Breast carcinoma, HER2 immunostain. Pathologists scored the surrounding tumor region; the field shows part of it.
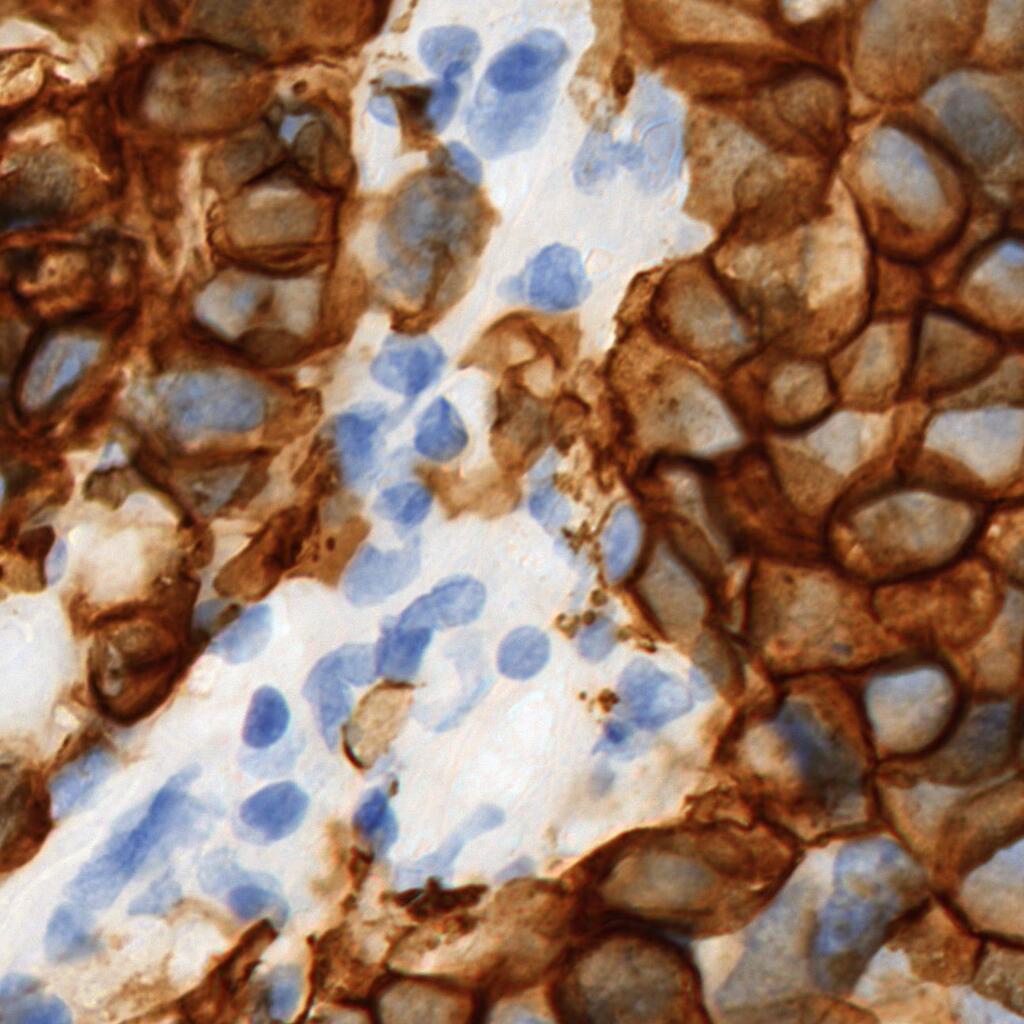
{"region_her2_score": "3+", "interpretation": "positive"}